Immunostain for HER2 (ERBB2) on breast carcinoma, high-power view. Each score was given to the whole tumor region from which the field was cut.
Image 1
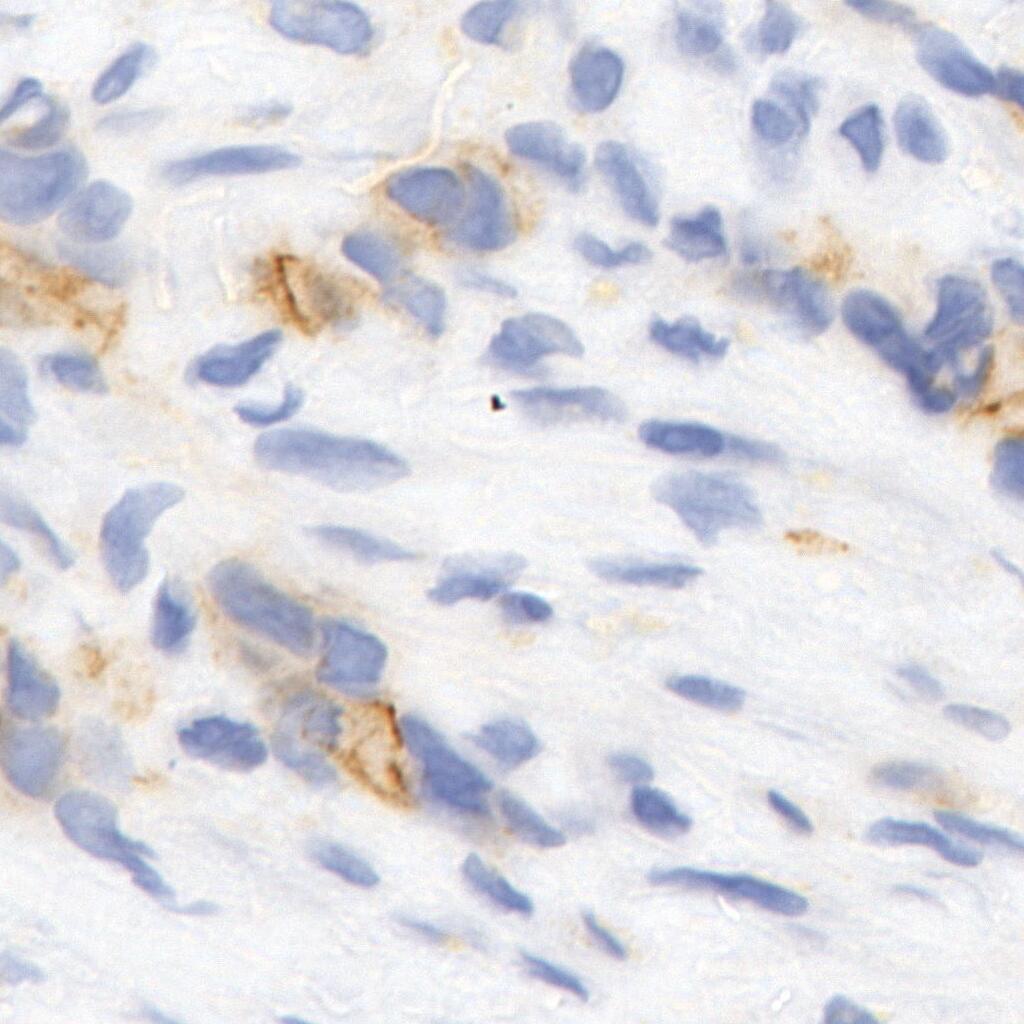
{"region_her2_score": "1+", "interpretation": "negative"}
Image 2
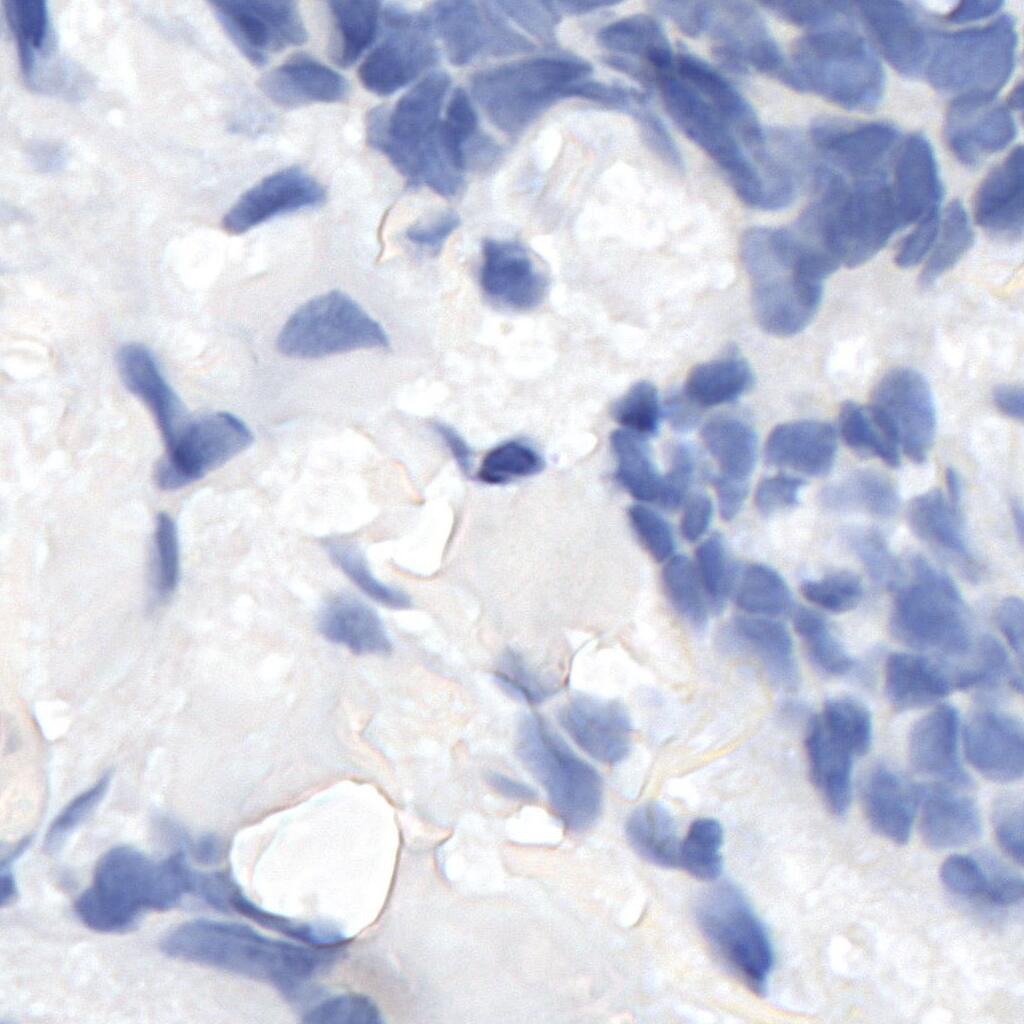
{"region_her2_score": "0", "interpretation": "negative"}